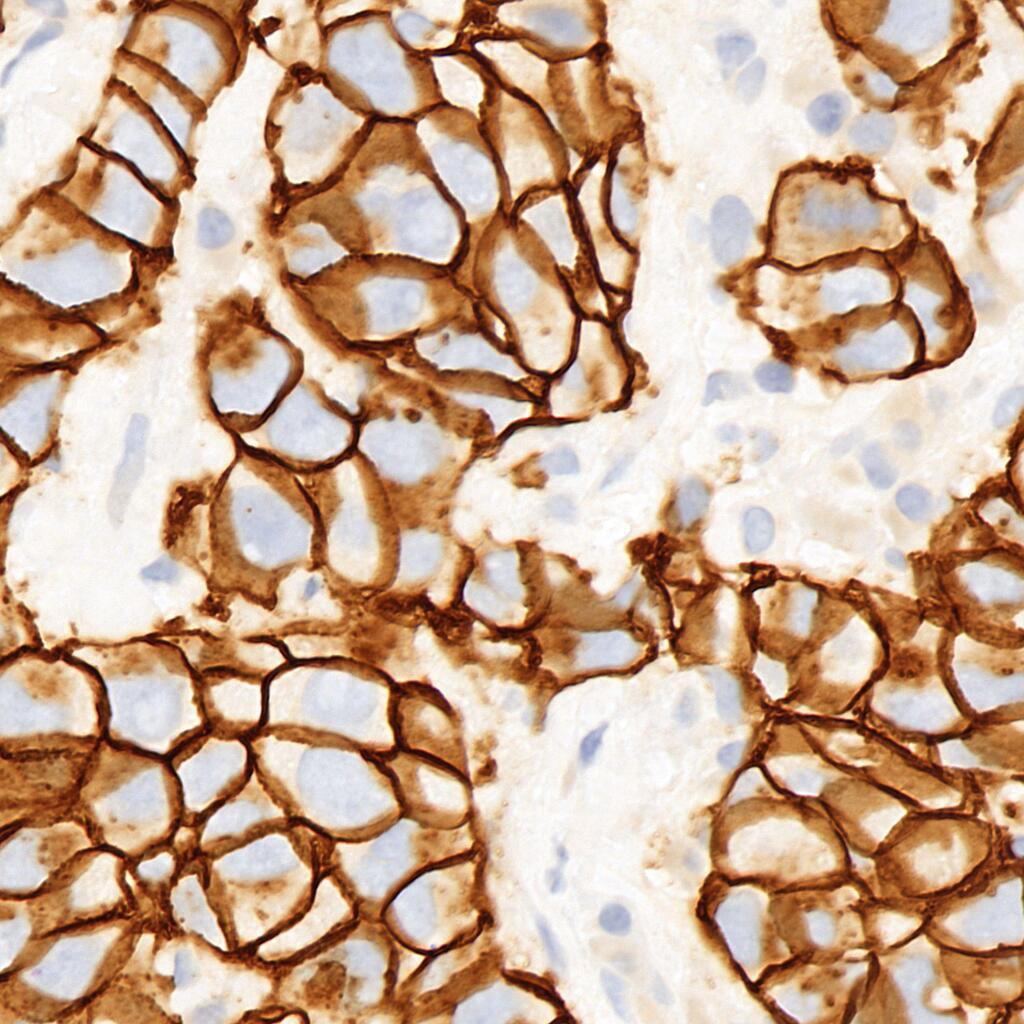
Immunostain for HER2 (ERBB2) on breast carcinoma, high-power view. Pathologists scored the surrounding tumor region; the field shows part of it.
HER2 score of the region: 3+ (positive).